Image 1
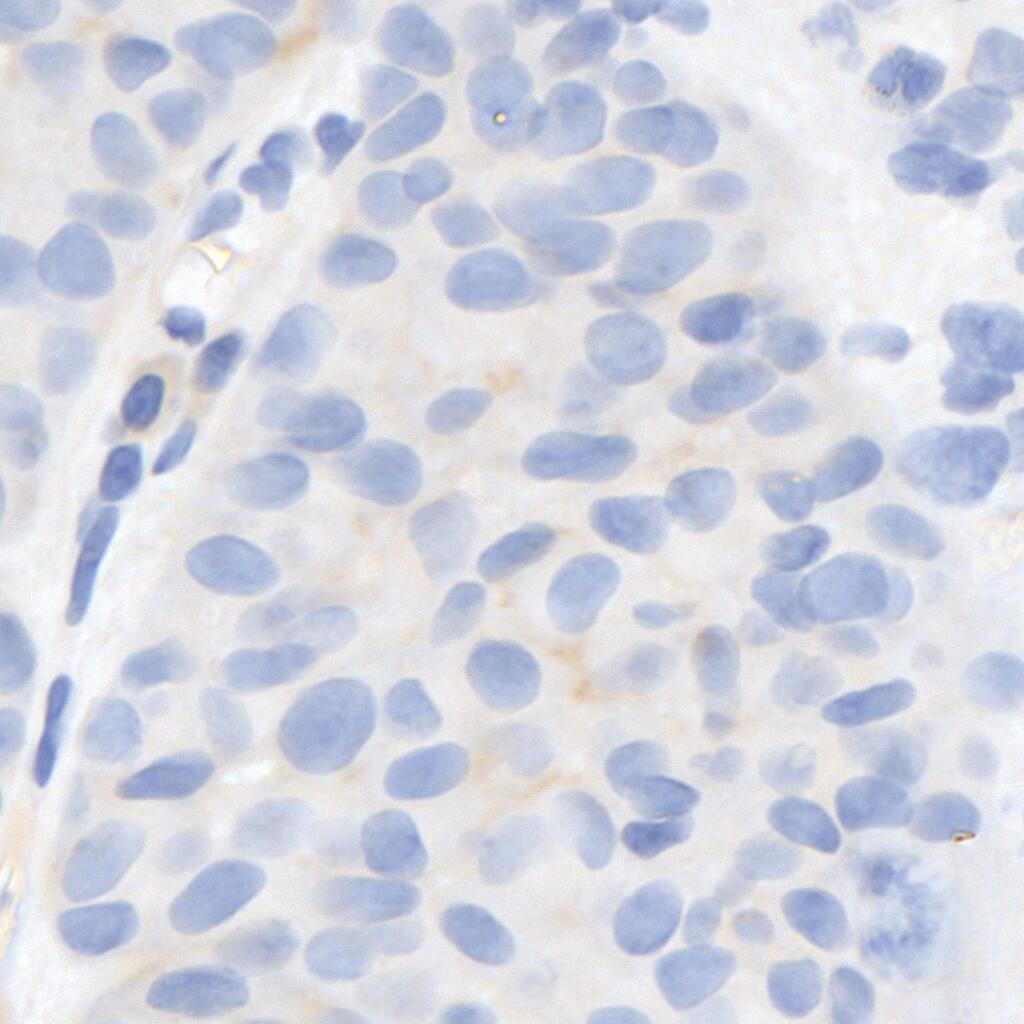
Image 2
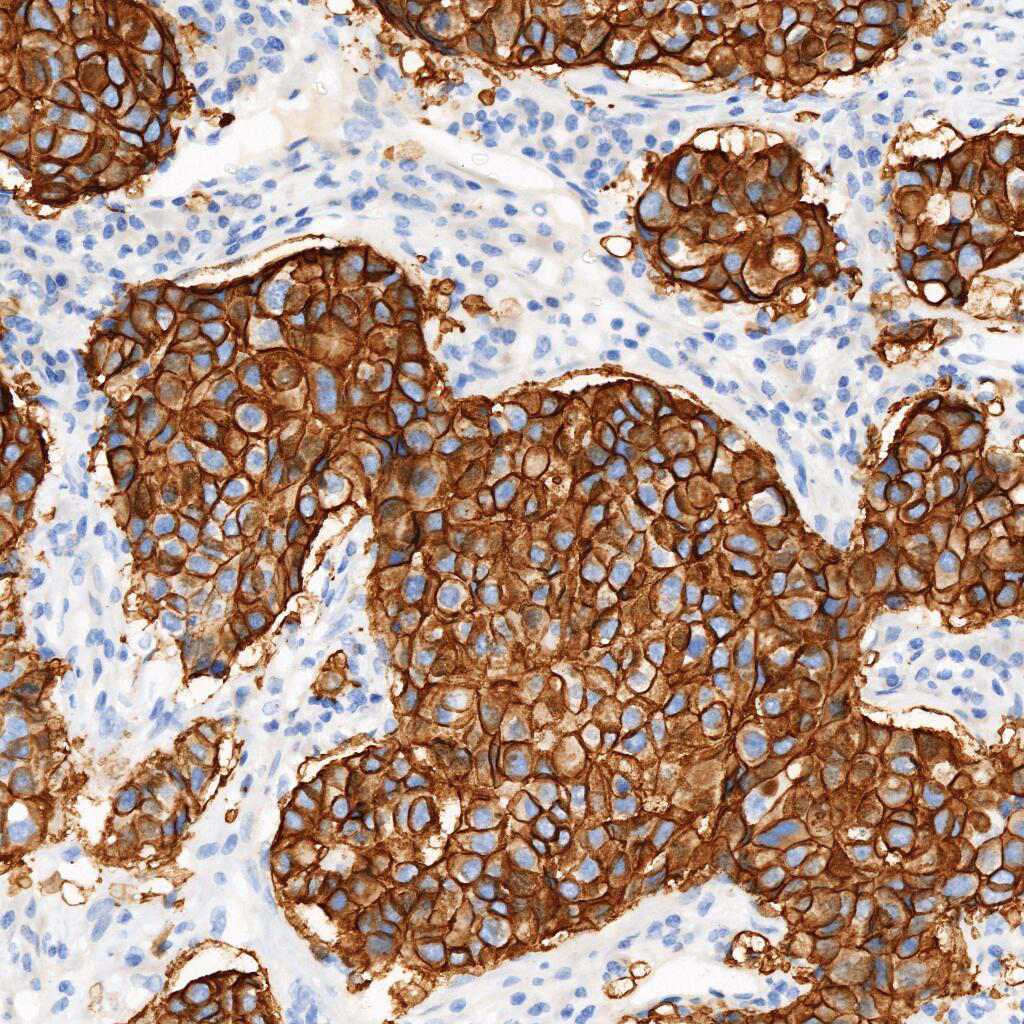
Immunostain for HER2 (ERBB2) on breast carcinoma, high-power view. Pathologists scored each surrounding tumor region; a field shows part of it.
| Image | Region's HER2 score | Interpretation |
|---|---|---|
| 1 | 0 | negative |
| 2 | 3+ | positive |